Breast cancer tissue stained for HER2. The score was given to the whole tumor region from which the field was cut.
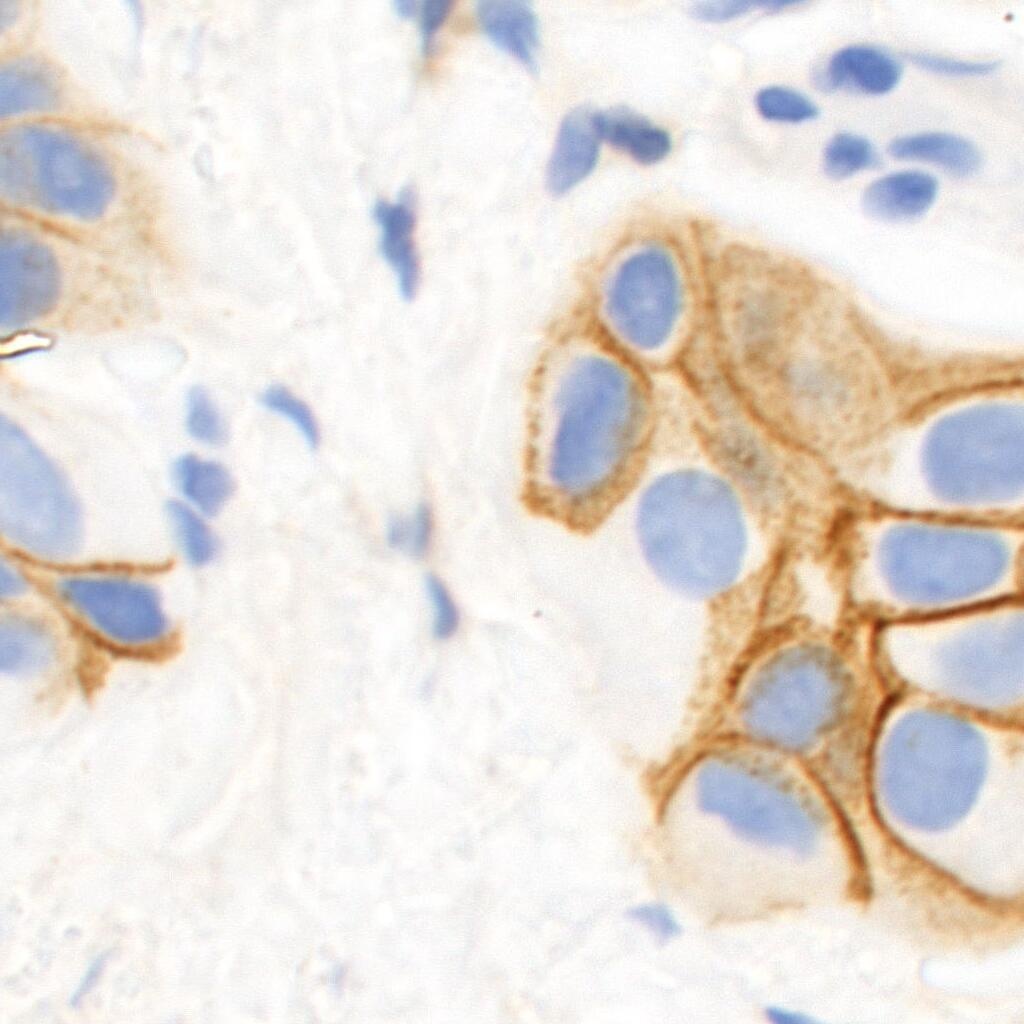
Region's HER2 IHC score: 2+
Interpretation: equivocal